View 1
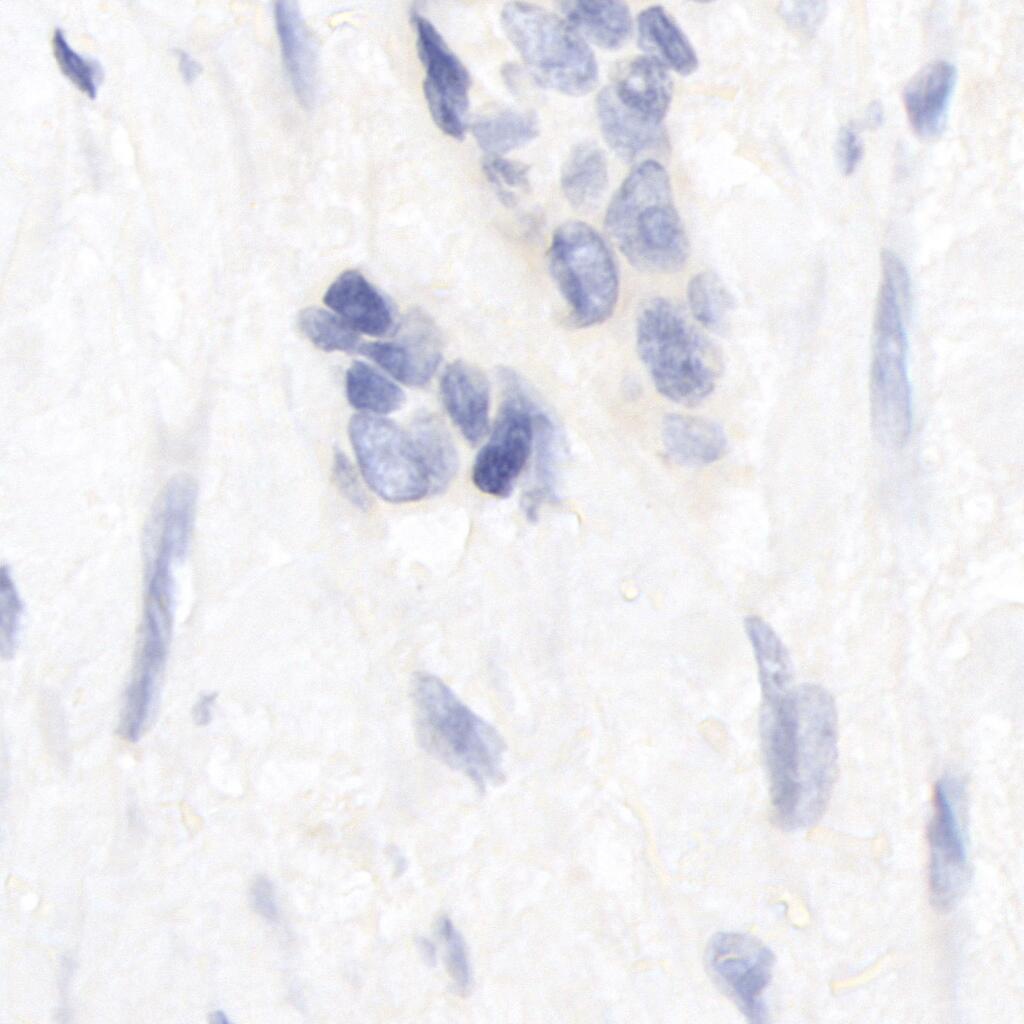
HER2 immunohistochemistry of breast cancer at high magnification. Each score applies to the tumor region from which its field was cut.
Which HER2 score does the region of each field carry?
Region's HER2 IHC score: 0, negative.
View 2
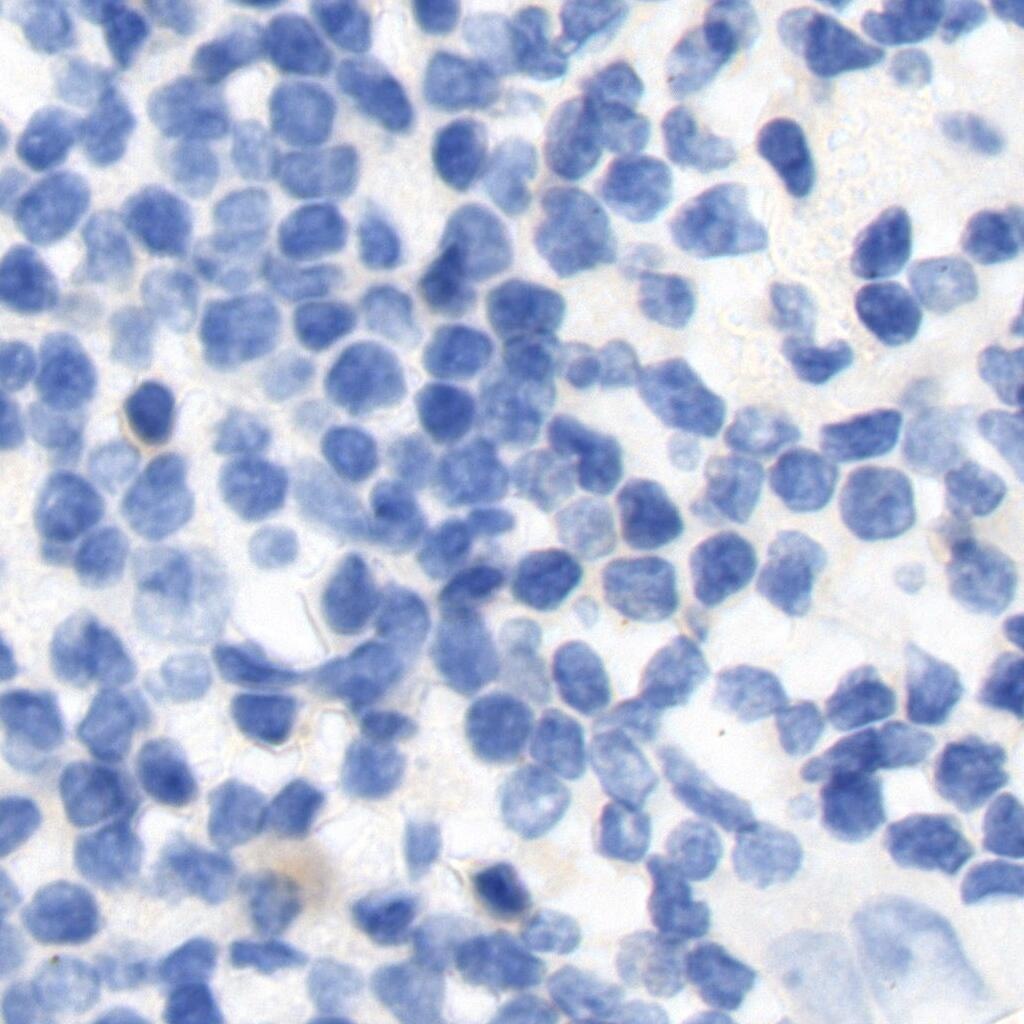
The region scores 0, which is negative.
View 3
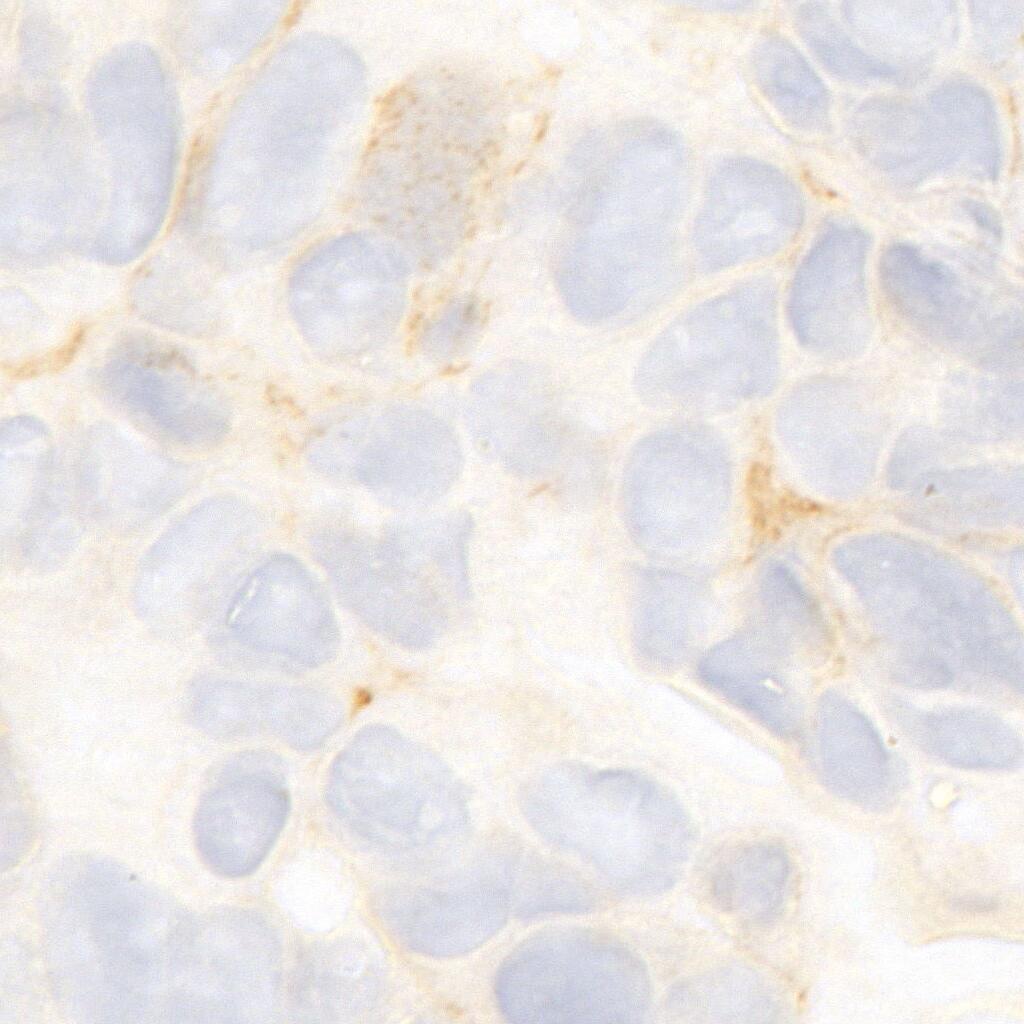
Region's HER2 IHC score: 1+, negative. This score means faint or weak, incomplete membrane staining.
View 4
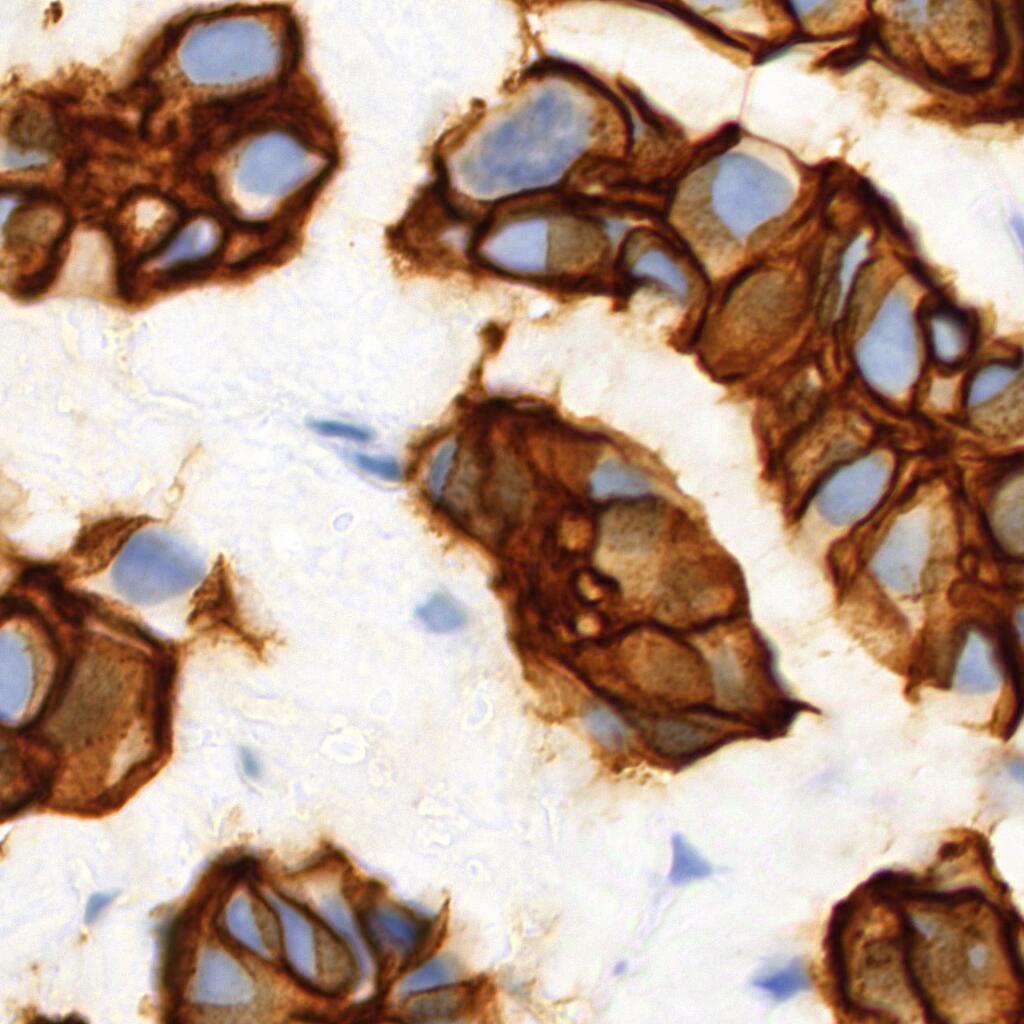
IHC score of the tumor region: 3+, positive.